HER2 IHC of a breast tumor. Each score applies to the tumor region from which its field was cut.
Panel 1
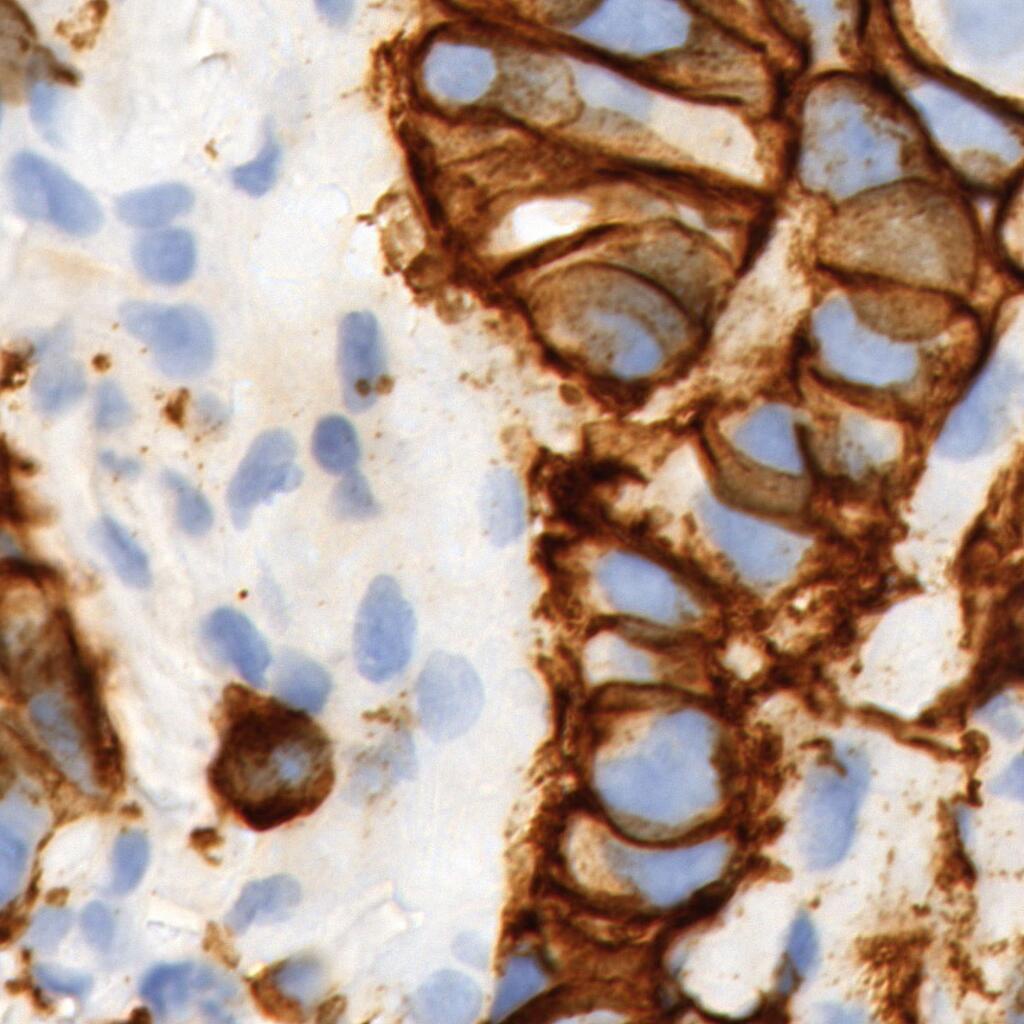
IHC score of the tumor region: 3+ (positive).
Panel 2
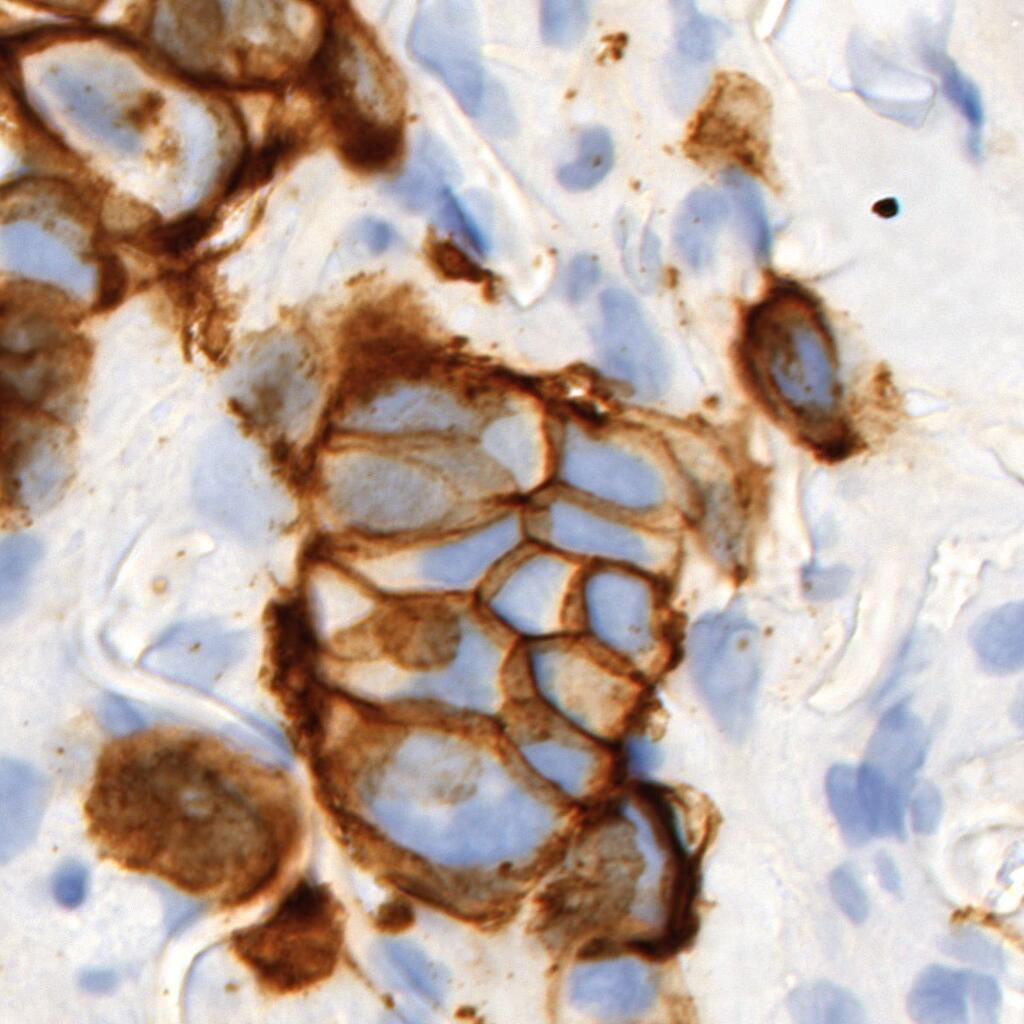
The region scores 3+, a score defined as intense, complete circumferential membrane staining in over 10% of tumor cells. The result is positive.
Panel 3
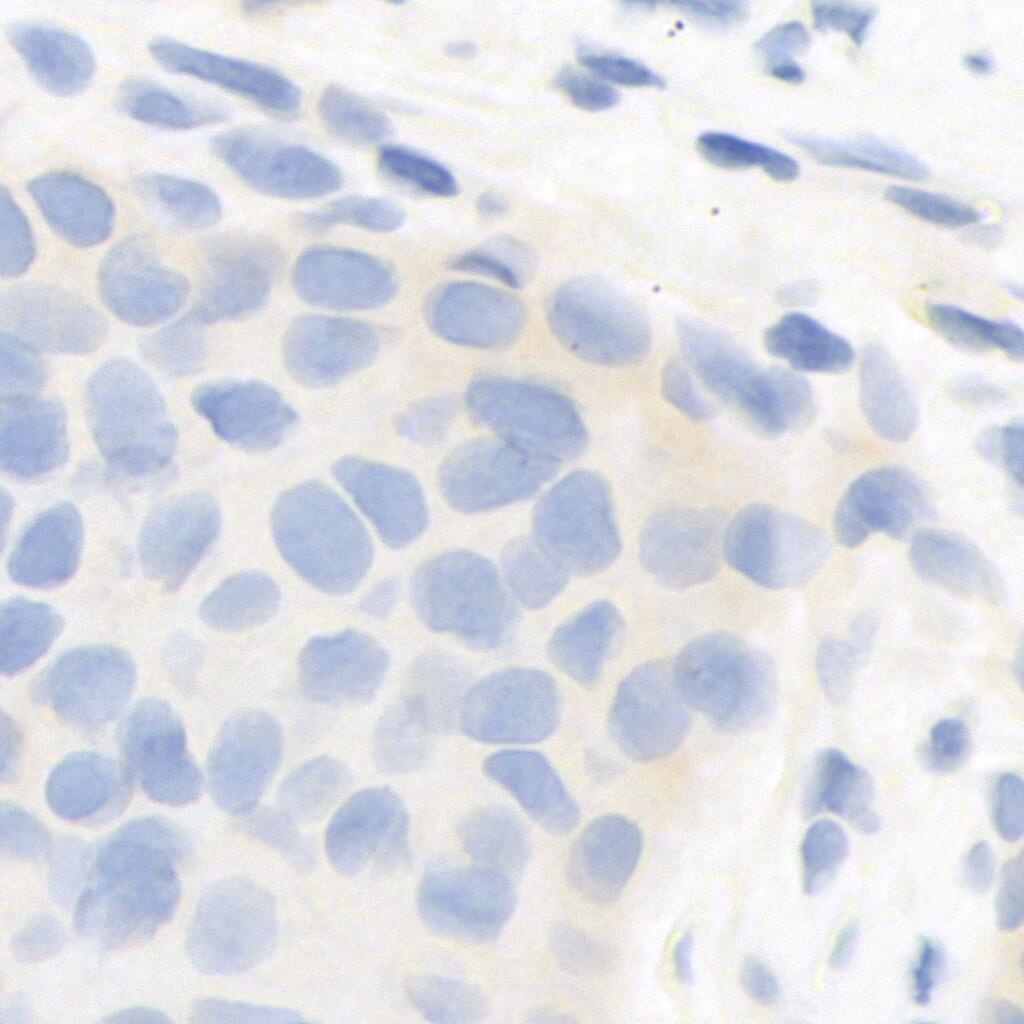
HER2 score of the region: 0 (negative).